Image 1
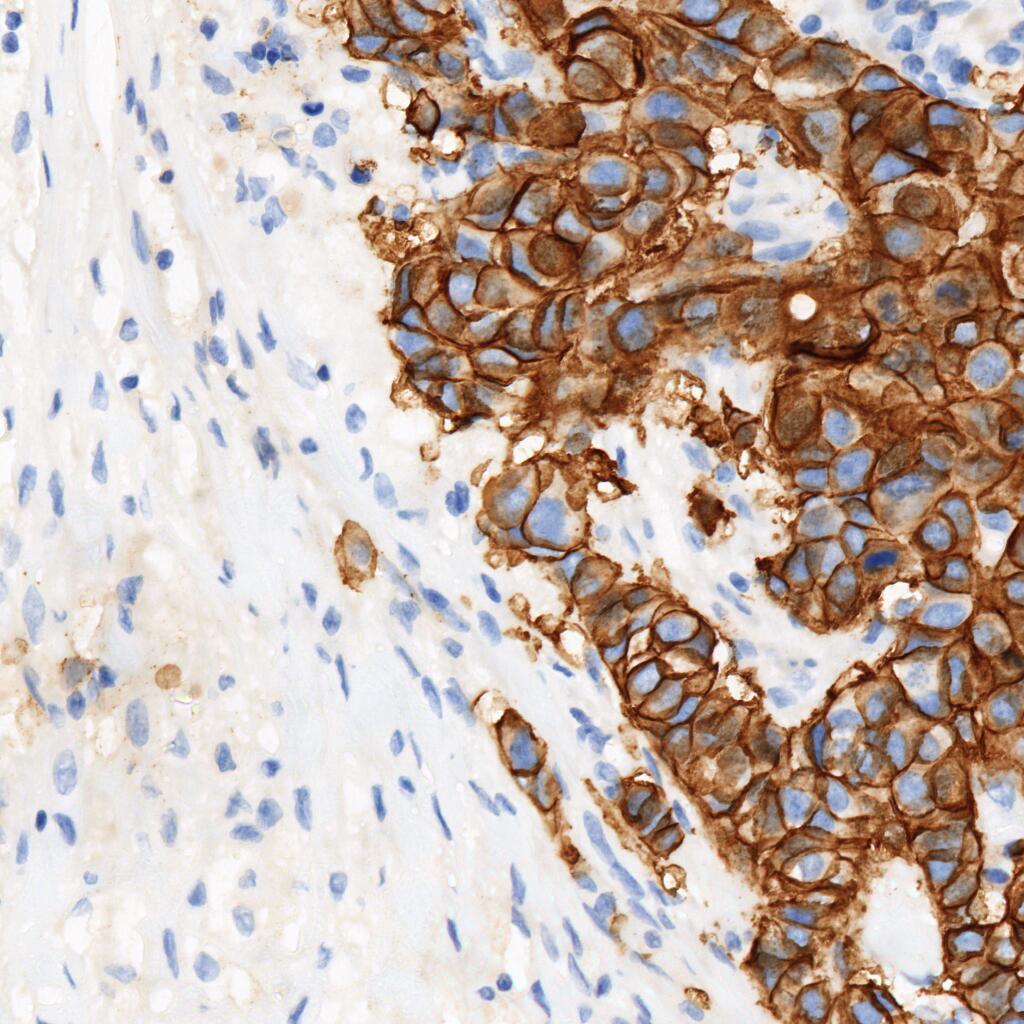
Breast carcinoma, HER2 immunostain.
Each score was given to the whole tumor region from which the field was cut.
IHC score of the tumor region: 3+
Interpretation: positive
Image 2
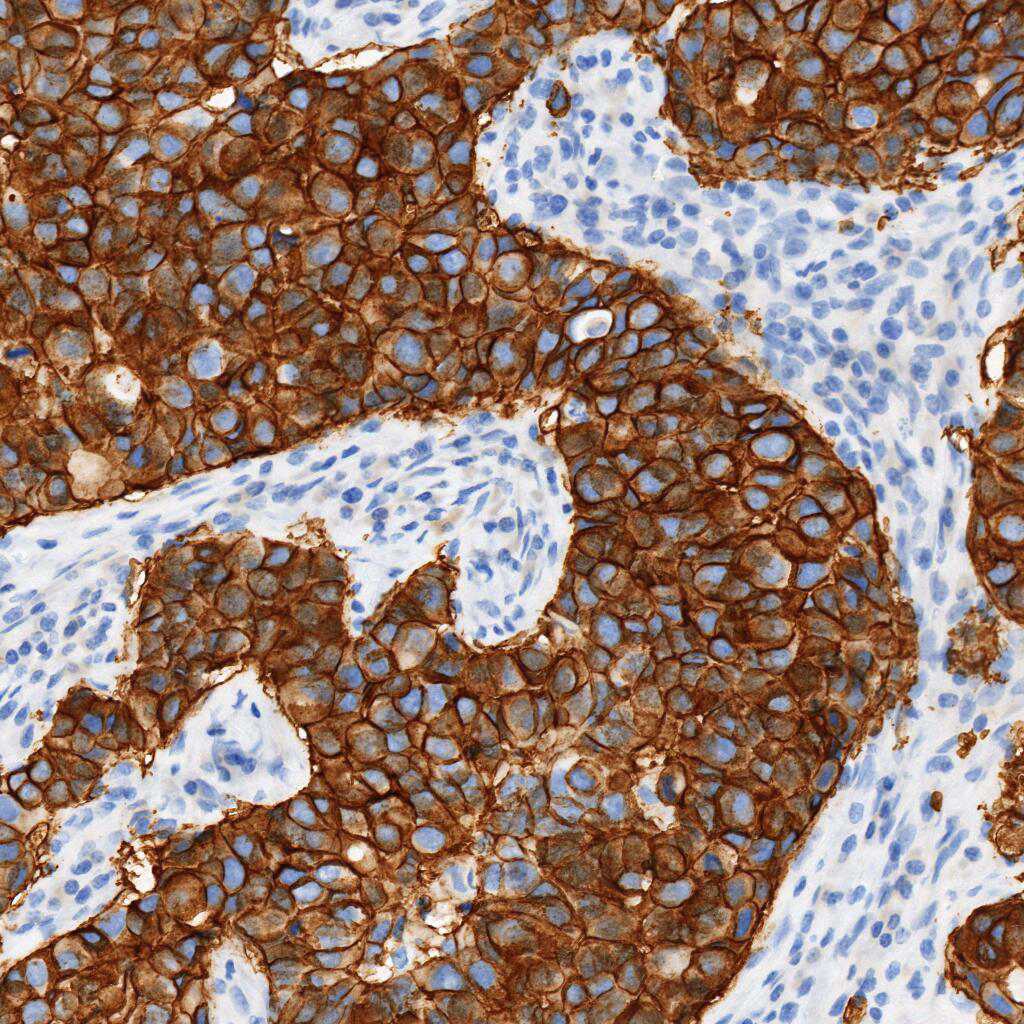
Region's HER2 IHC score: 3+
Interpretation: positive
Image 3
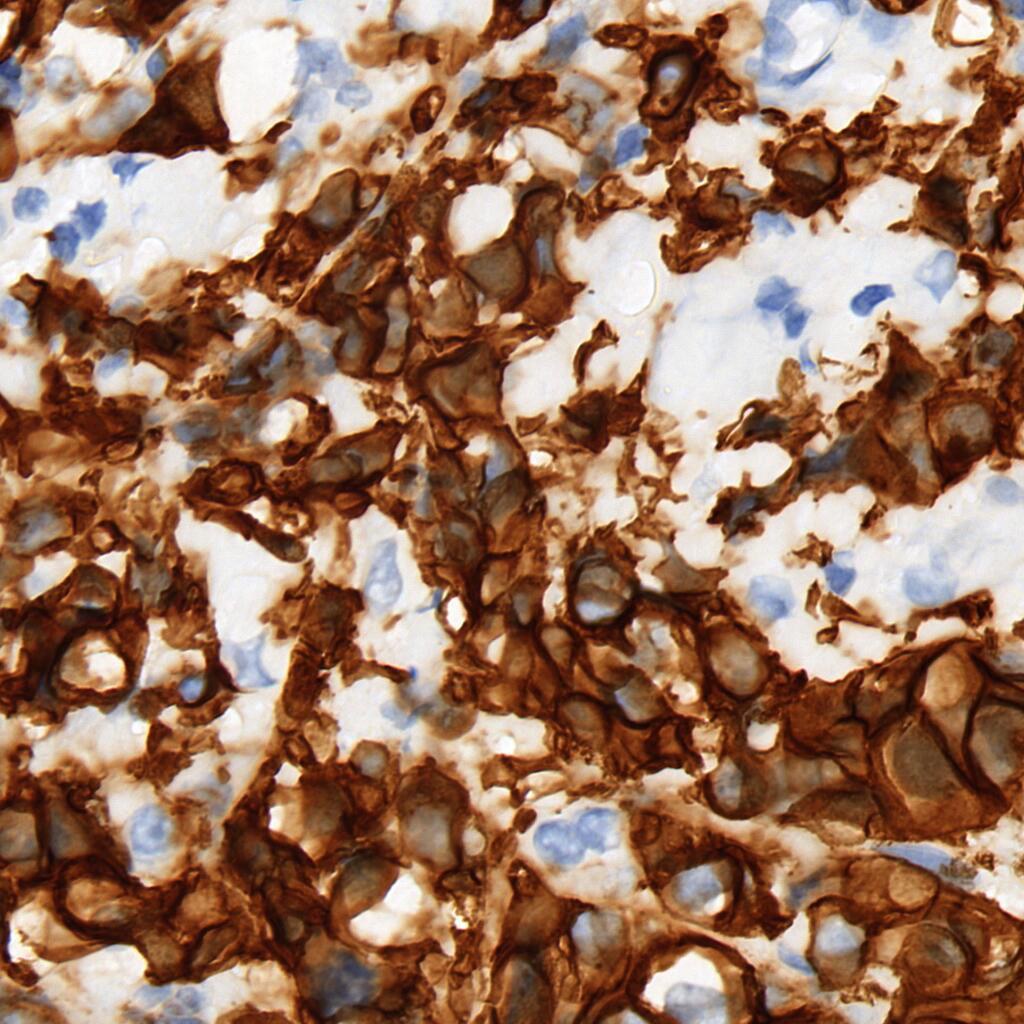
IHC score of the tumor region: 3+
Interpretation: positive